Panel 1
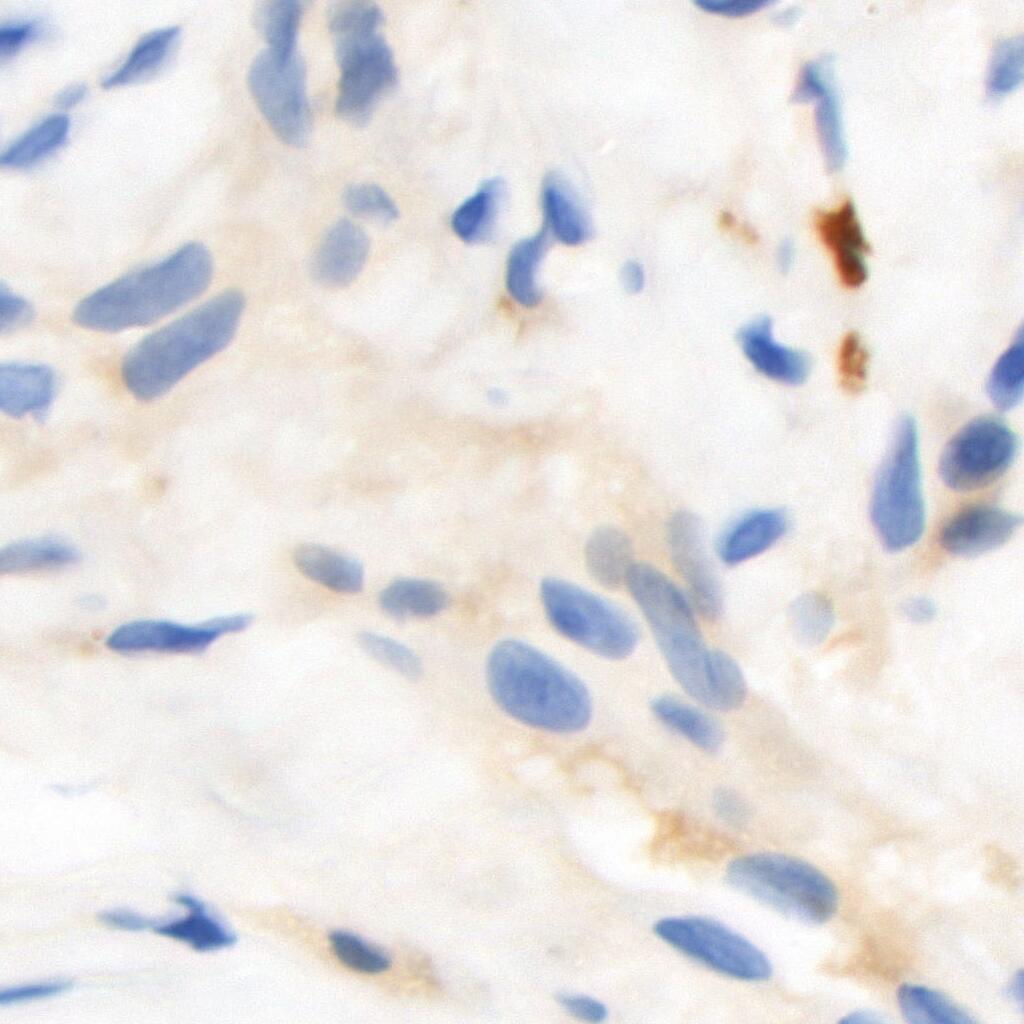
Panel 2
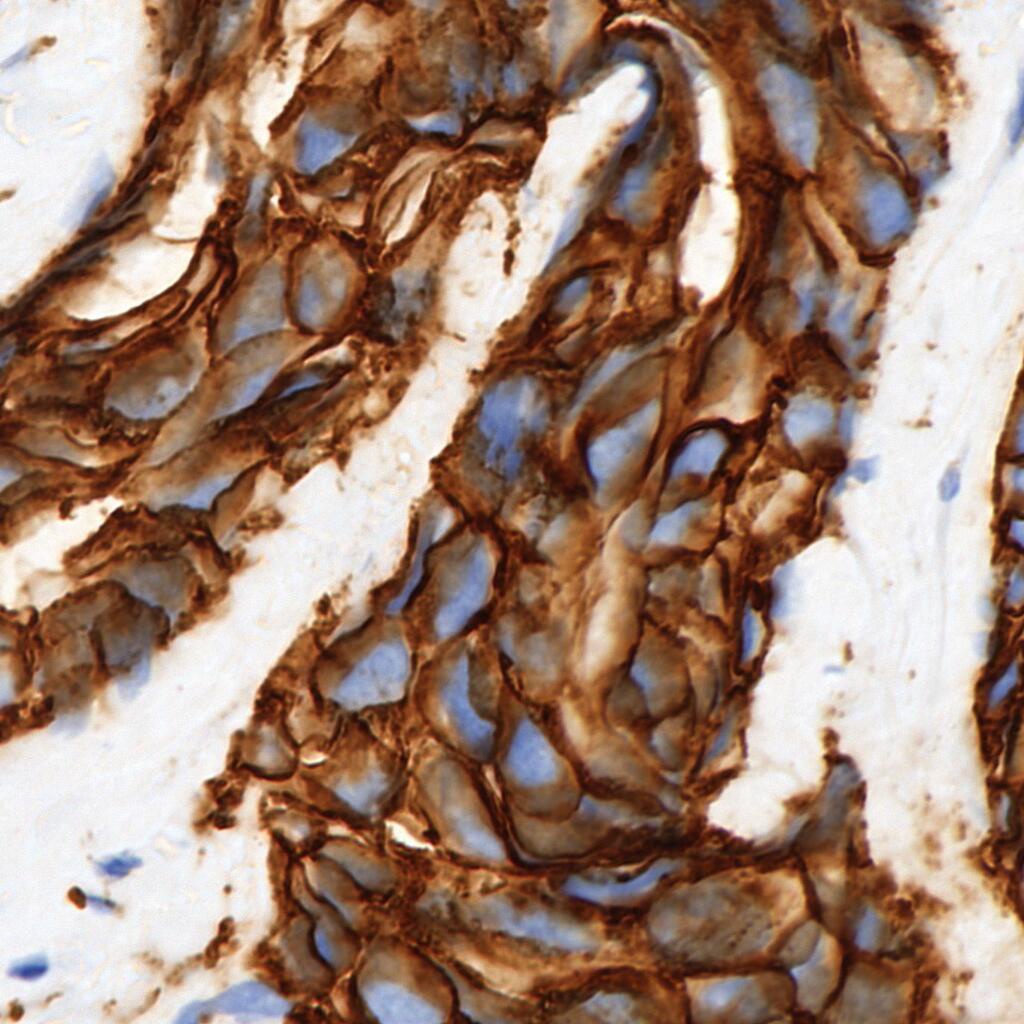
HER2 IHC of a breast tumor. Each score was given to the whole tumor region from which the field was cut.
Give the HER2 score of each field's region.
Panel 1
HER2 score of the region: 0, negative.
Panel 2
The region scores 3+, which is positive.